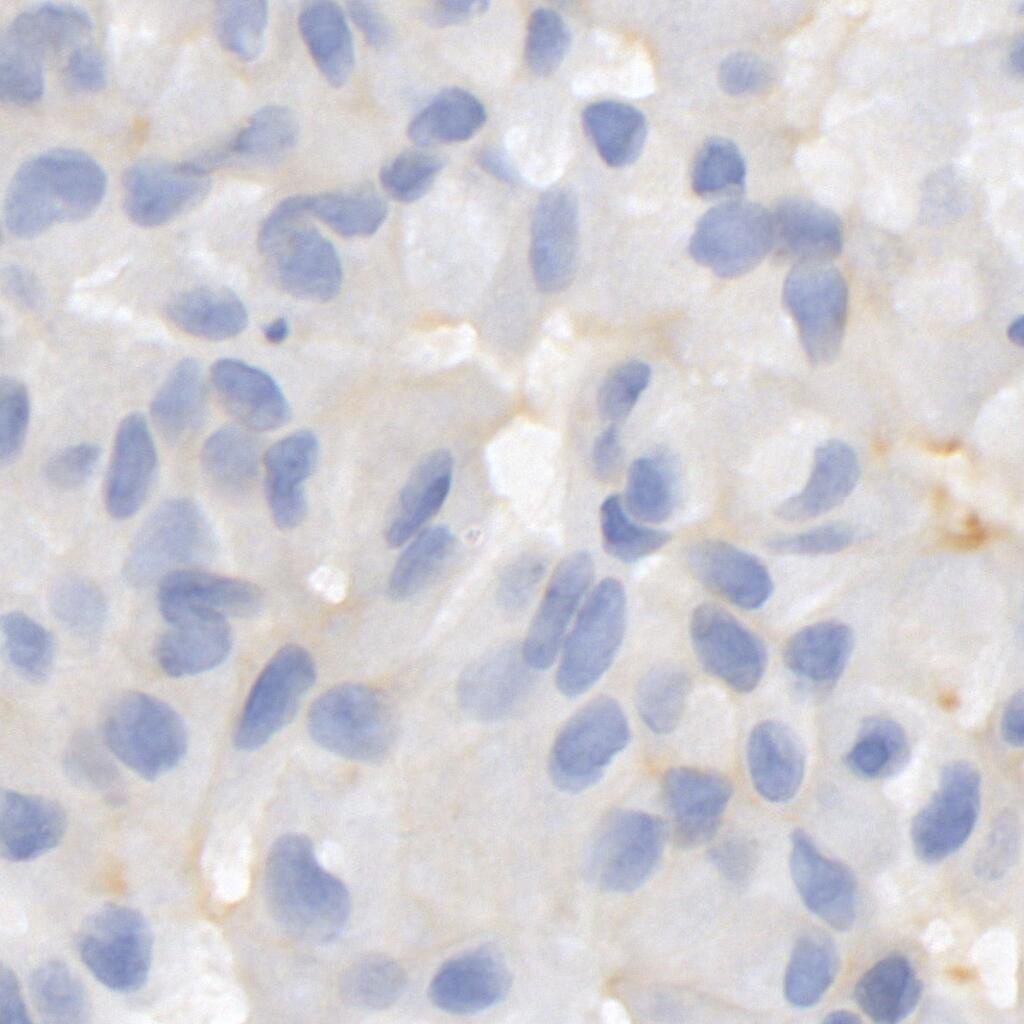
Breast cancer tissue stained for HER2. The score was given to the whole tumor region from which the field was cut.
The region is negative for HER2 by immunohistochemistry (score 0).